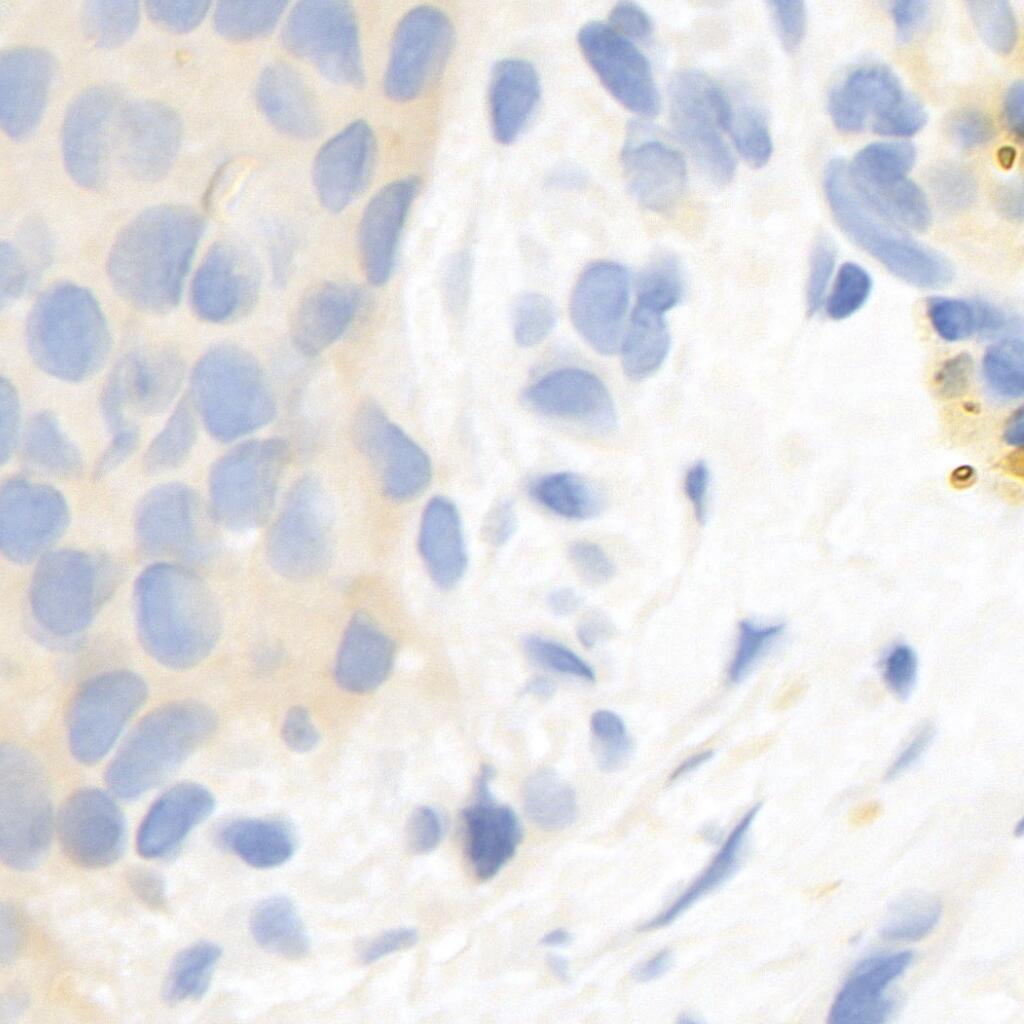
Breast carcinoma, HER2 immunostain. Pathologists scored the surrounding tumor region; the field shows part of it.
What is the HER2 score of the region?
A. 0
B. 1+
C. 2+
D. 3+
A. 0